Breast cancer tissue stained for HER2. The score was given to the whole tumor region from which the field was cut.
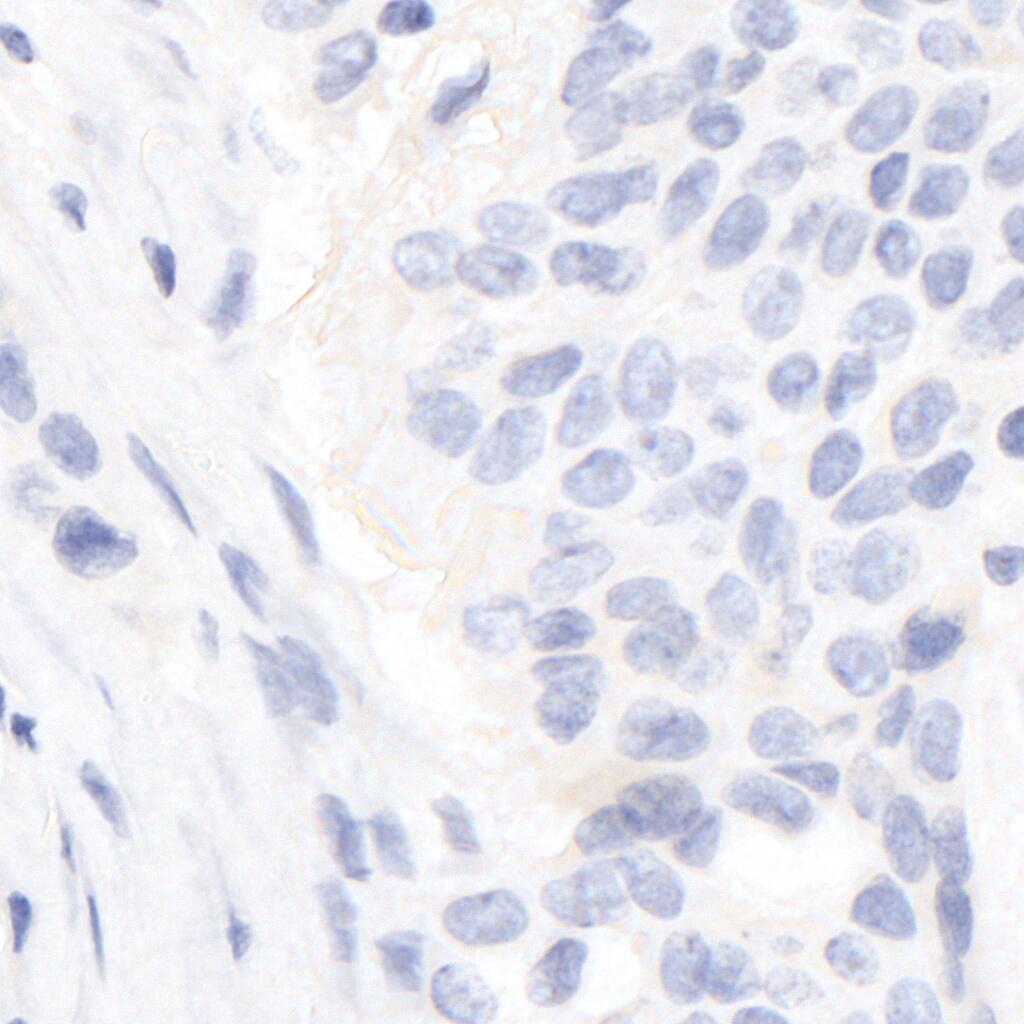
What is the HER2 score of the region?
The region is negative for HER2 by immunohistochemistry (score 0).